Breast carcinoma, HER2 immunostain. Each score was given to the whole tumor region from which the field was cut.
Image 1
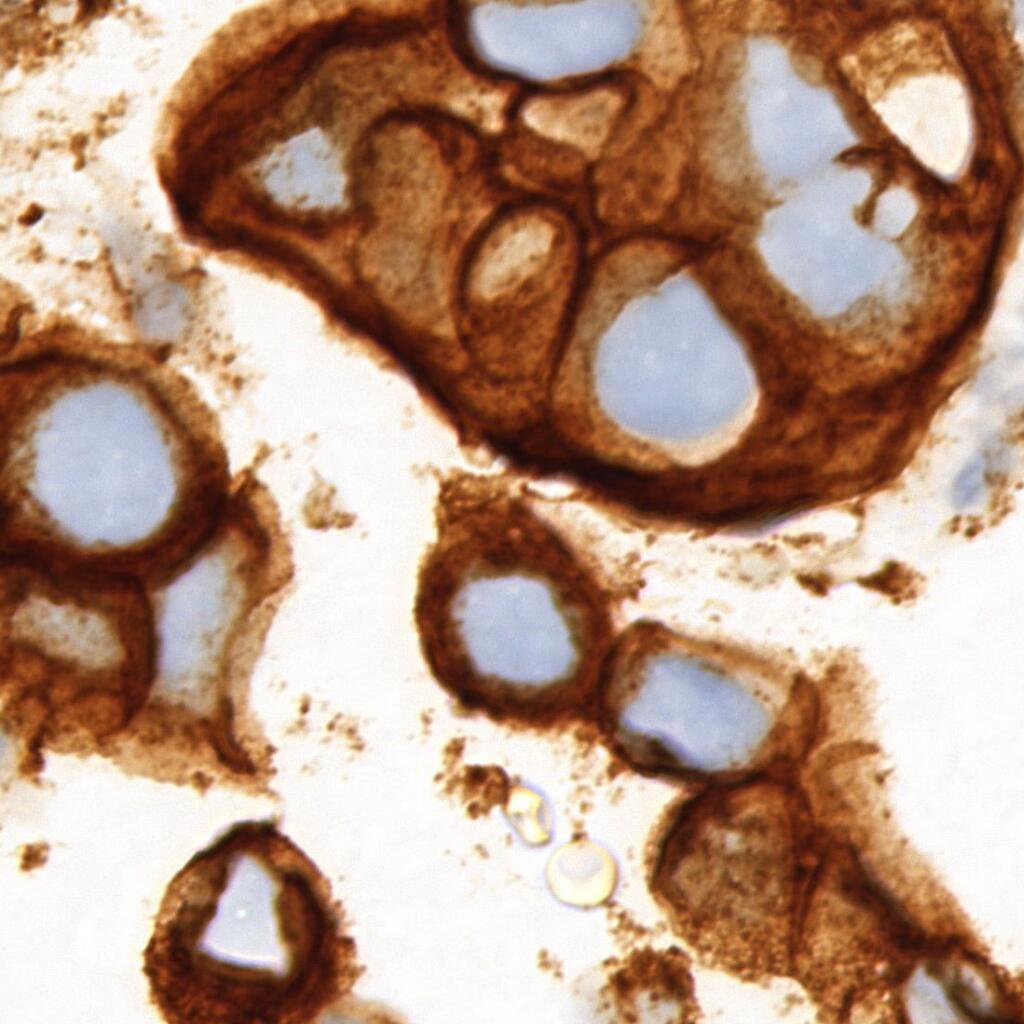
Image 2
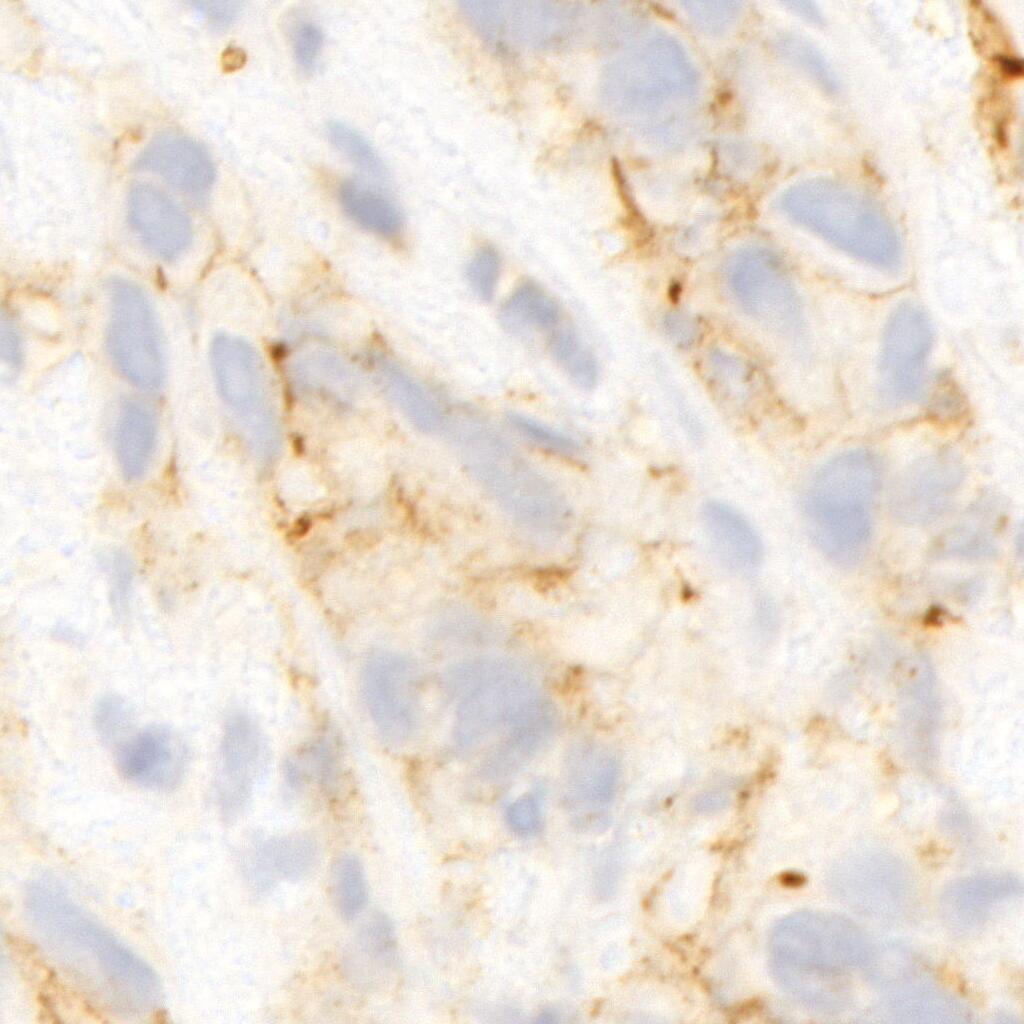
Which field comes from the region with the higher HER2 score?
The region of Image 1 (3+) scores higher than the region of Image 2 (1+).
Image 1: positive.
Image 2: negative.